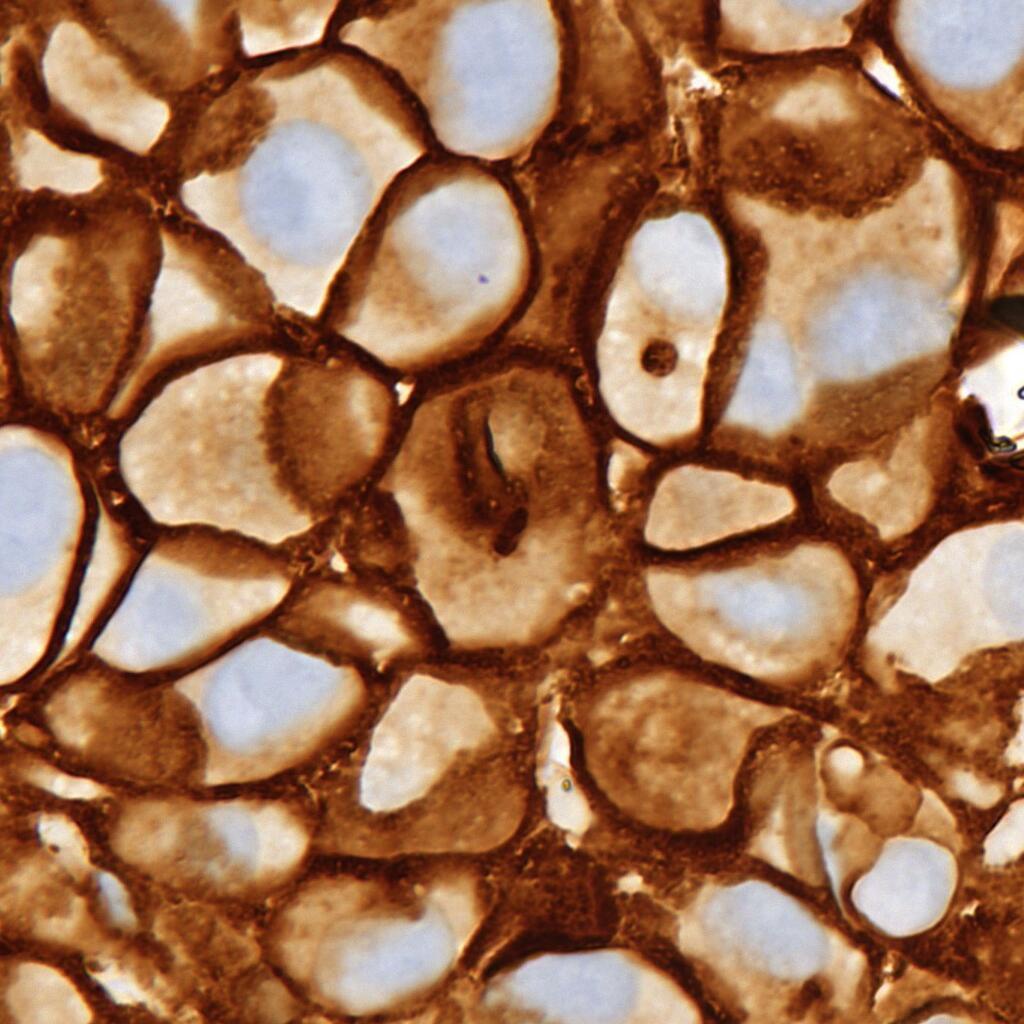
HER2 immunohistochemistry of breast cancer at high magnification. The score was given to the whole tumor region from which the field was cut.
The region is positive for HER2 by immunohistochemistry (score 3+).